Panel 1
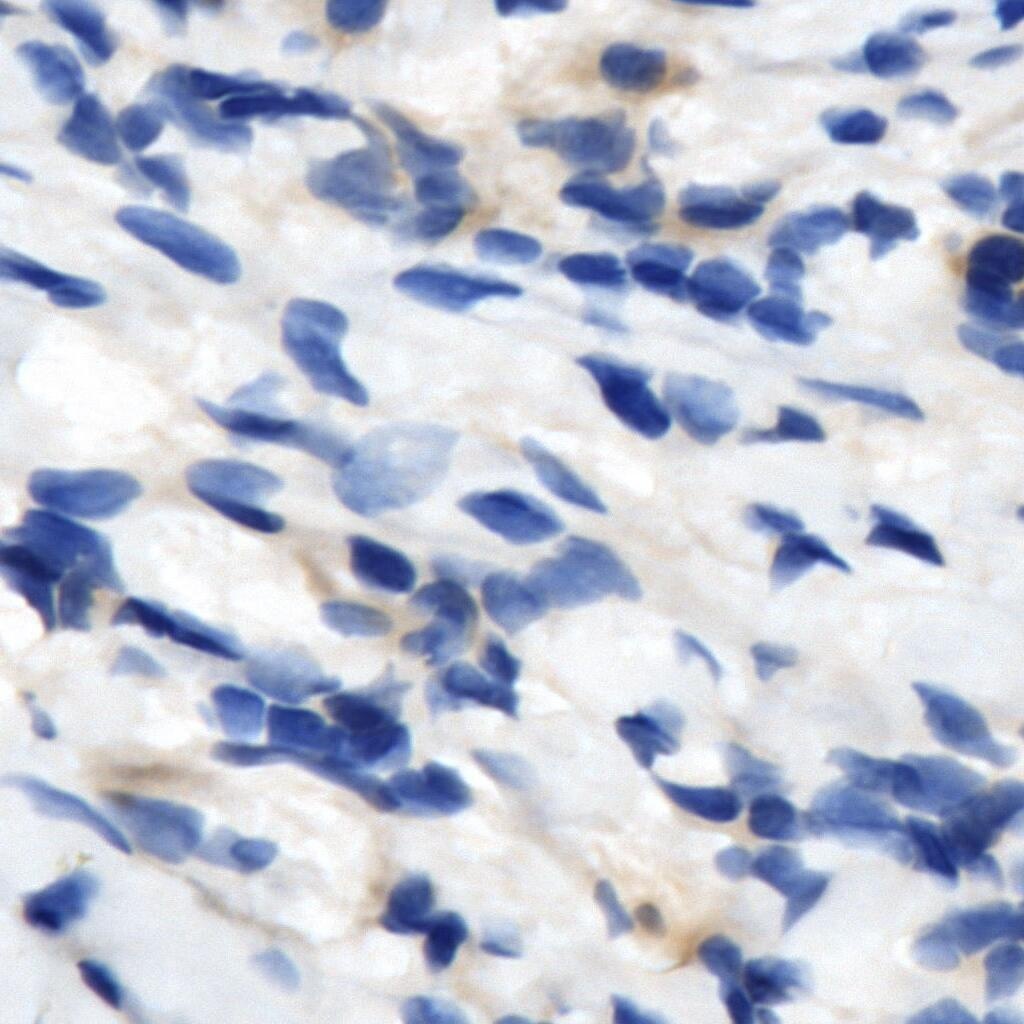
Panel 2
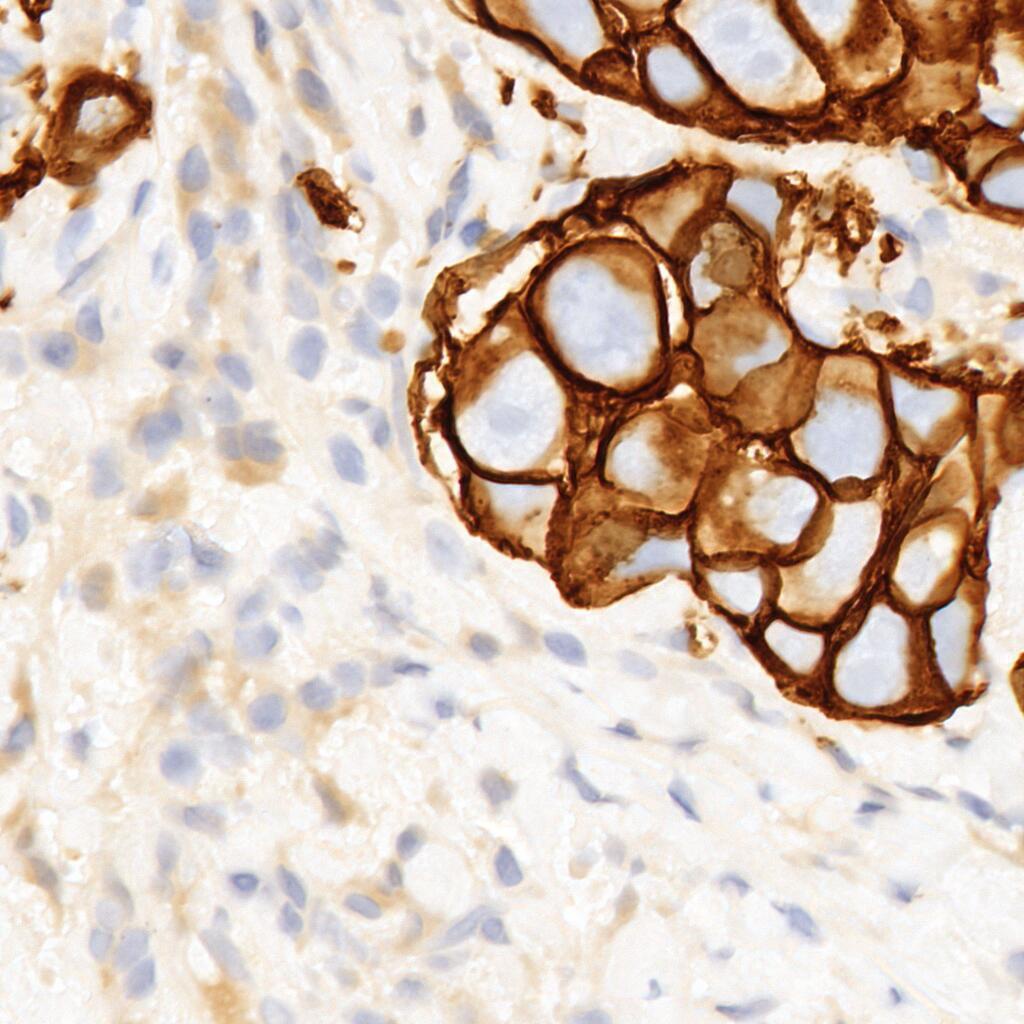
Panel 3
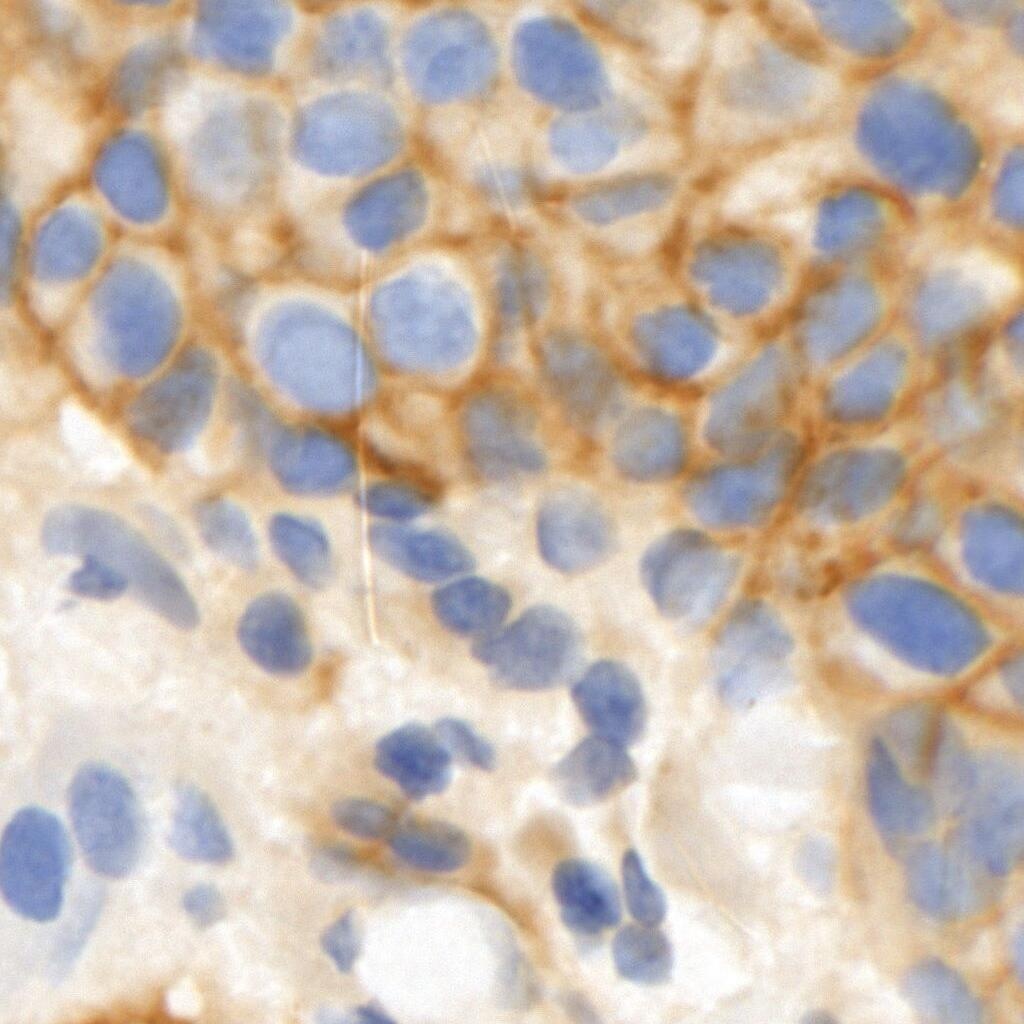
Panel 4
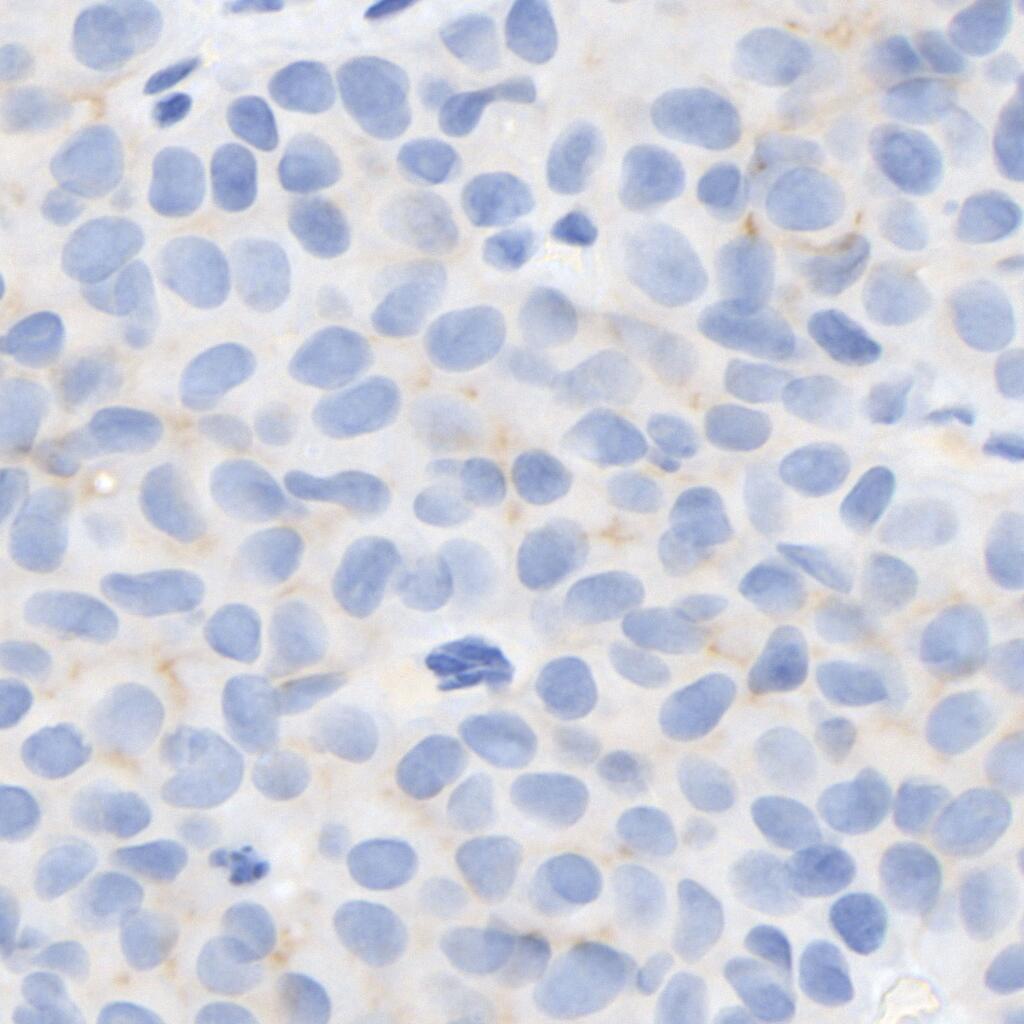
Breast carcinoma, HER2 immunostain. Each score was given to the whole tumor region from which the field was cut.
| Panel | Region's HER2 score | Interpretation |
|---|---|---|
| 1 | 0 | negative |
| 2 | 3+ | positive |
| 3 | 2+ | equivocal |
| 4 | 0 | negative |